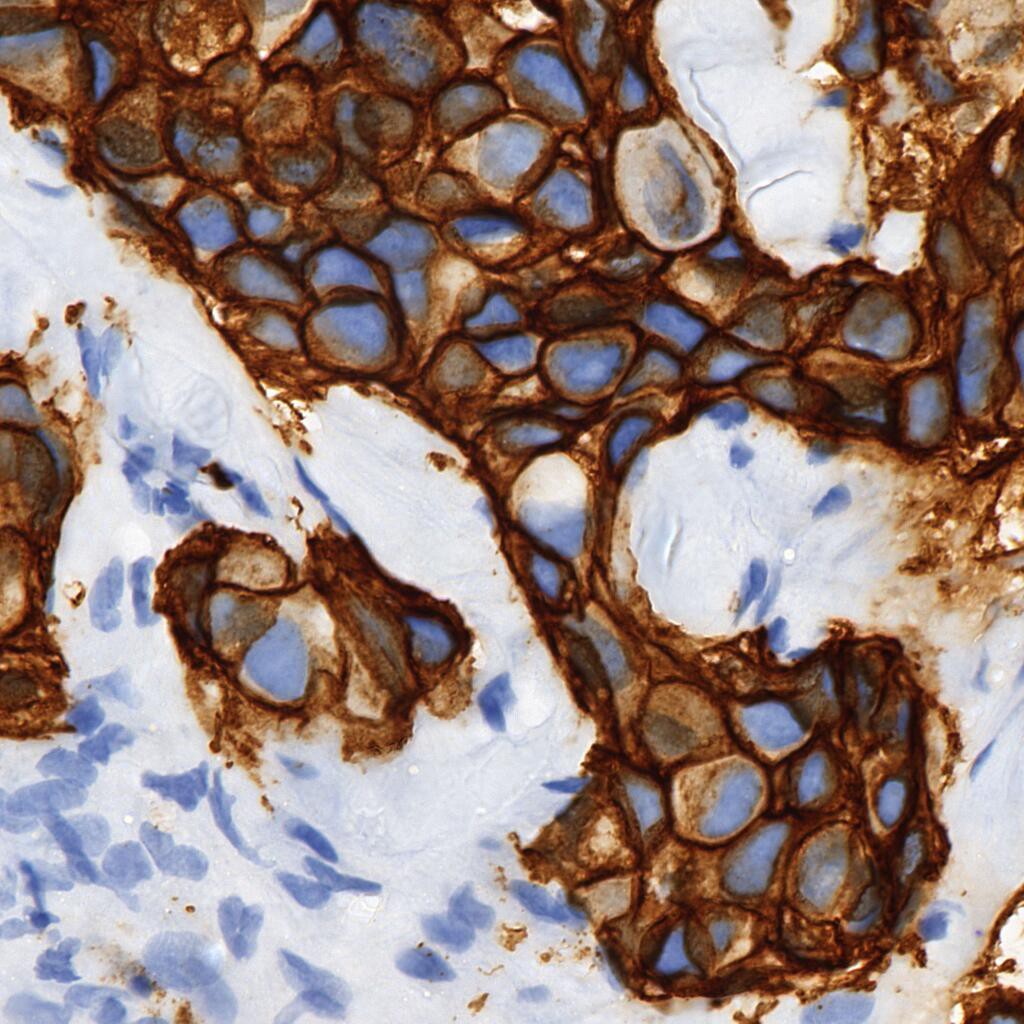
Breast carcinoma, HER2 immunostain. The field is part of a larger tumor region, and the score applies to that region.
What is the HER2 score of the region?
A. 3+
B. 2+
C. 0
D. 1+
A. 3+